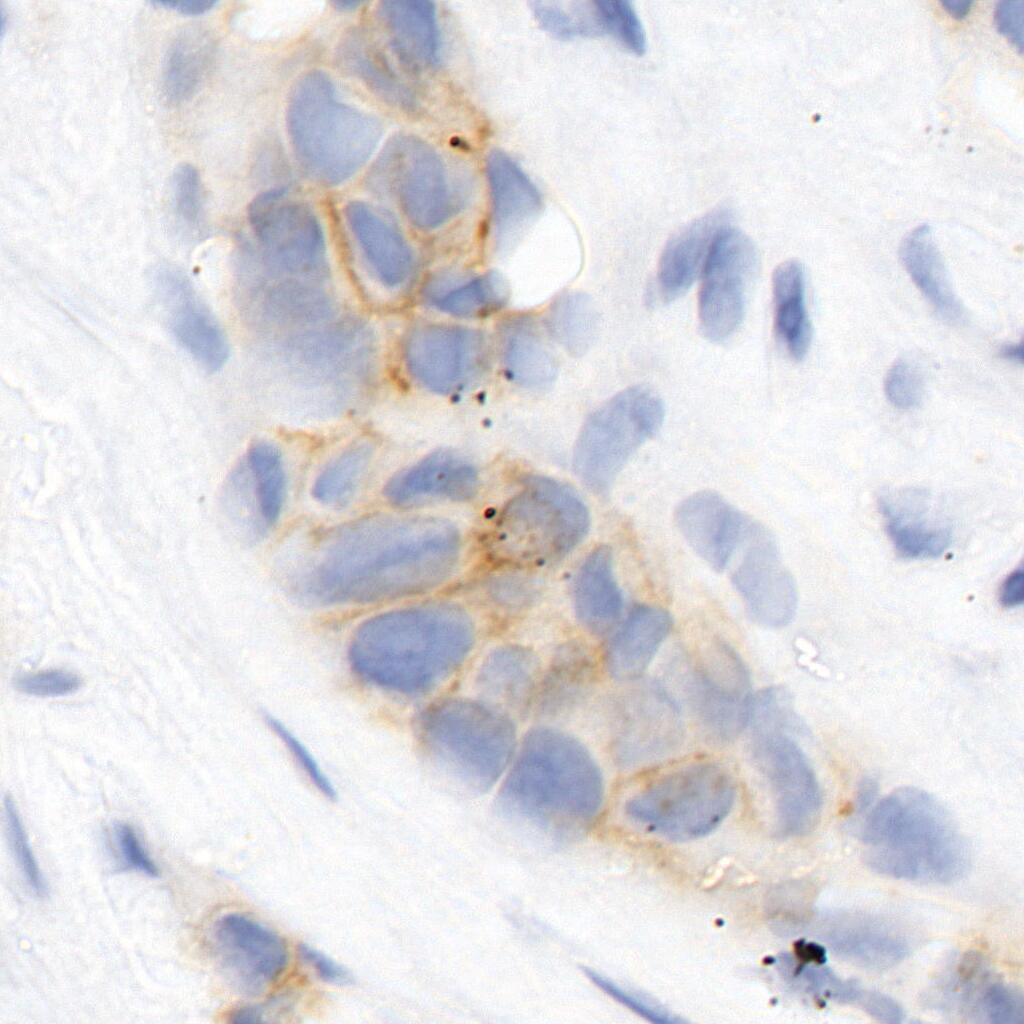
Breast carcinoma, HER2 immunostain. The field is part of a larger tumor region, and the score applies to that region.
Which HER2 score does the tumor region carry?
IHC score of the tumor region: 1+, negative. This score means faint or weak, incomplete membrane staining. A patient's HER2 score is read over the whole tumor, not one field.